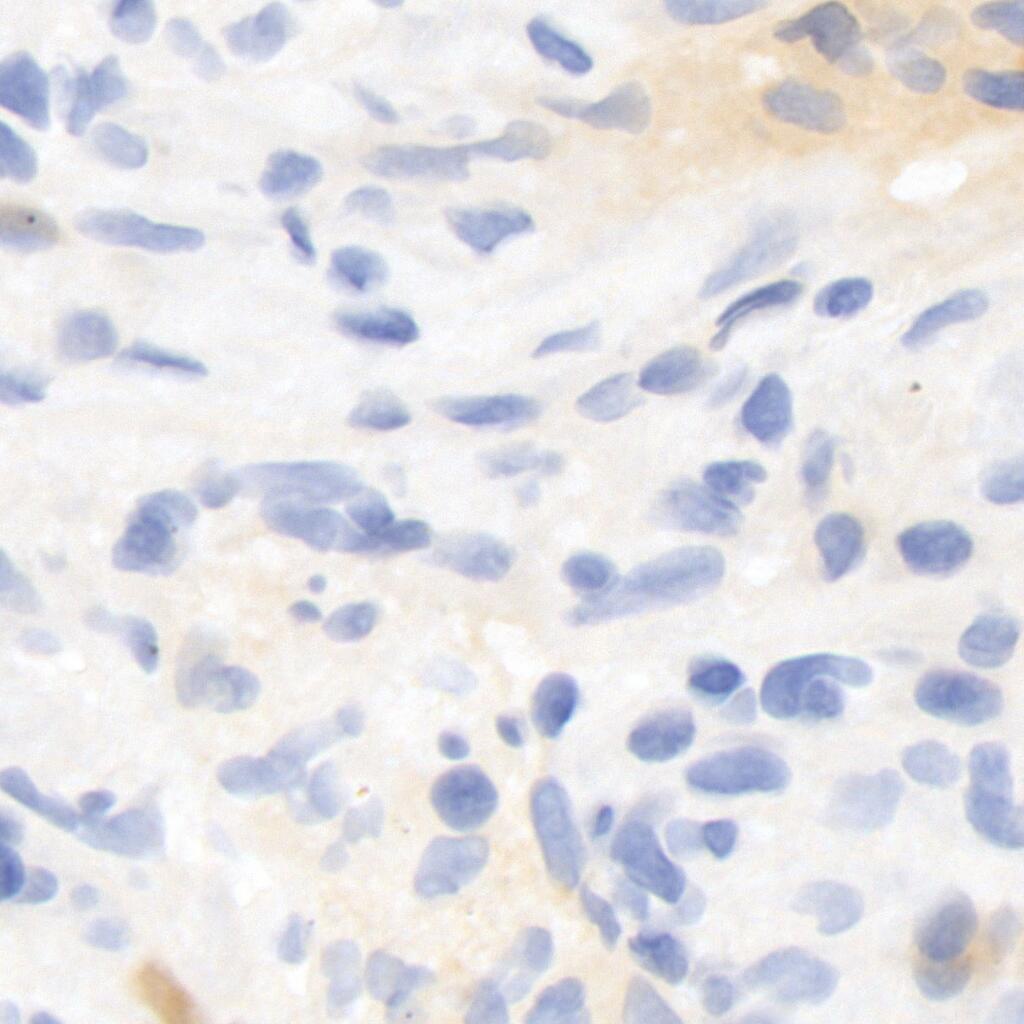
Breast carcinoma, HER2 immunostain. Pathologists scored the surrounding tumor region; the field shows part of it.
Region's HER2 IHC score: 0
Interpretation: negative